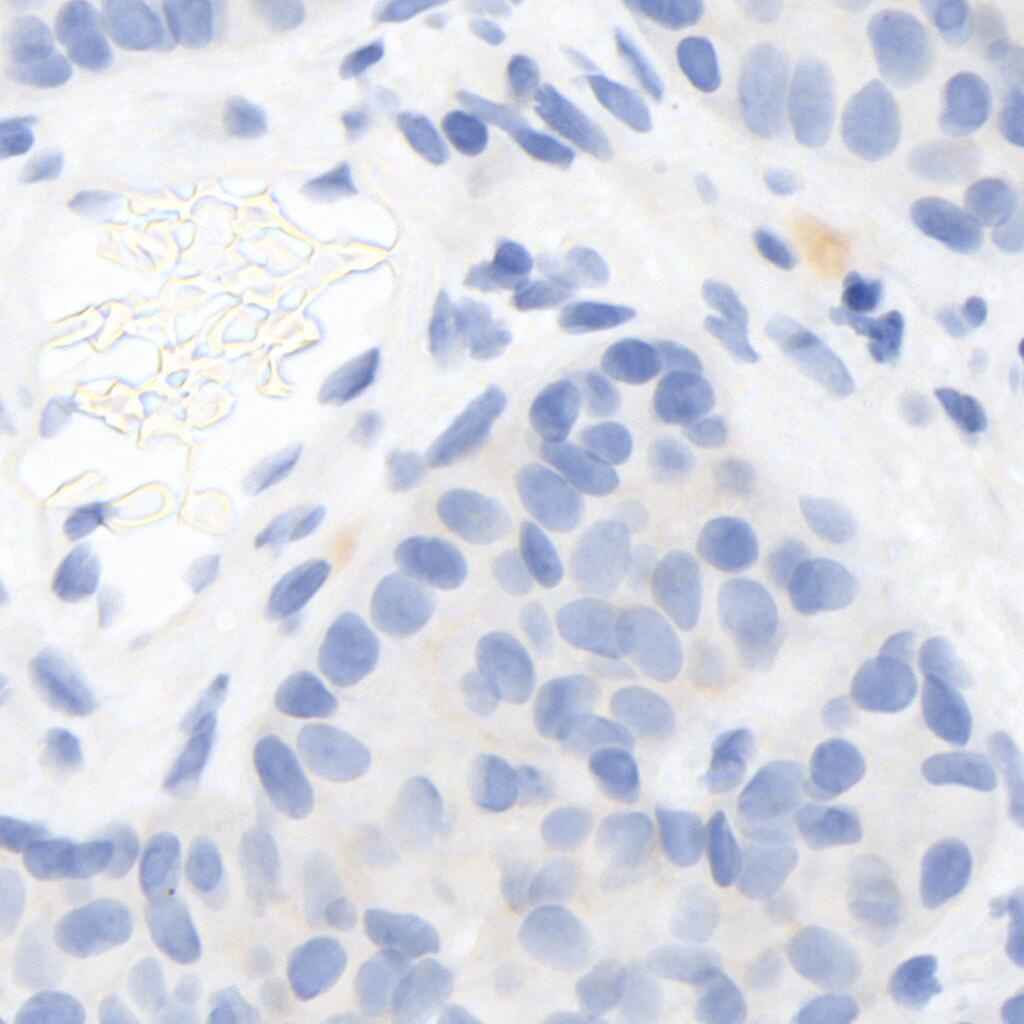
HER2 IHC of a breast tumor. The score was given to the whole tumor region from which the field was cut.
Region's HER2 IHC score: 0
Interpretation: negative